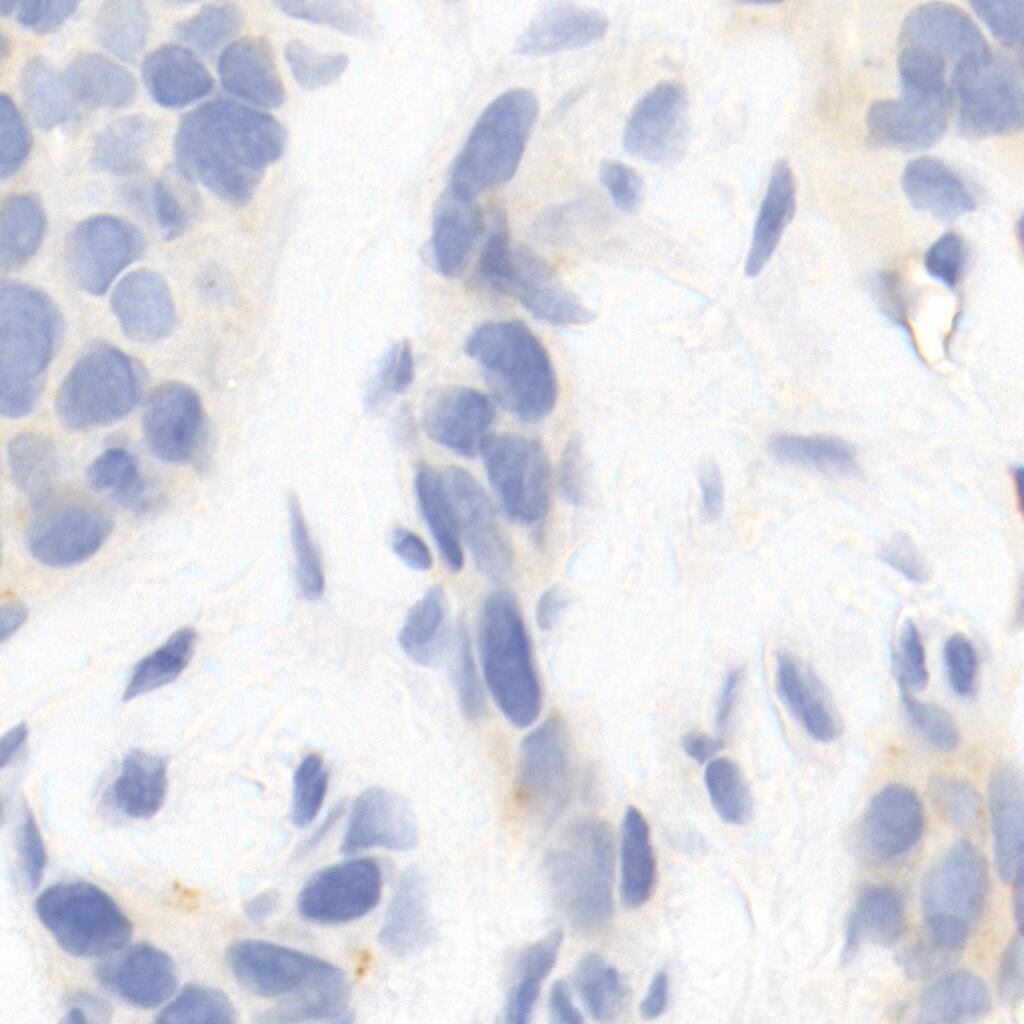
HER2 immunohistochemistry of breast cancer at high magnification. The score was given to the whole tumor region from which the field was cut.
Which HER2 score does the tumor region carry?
The region scores 0, which is negative. One field does not decide a patient's score, which is read over all tumor cells in the specimen.